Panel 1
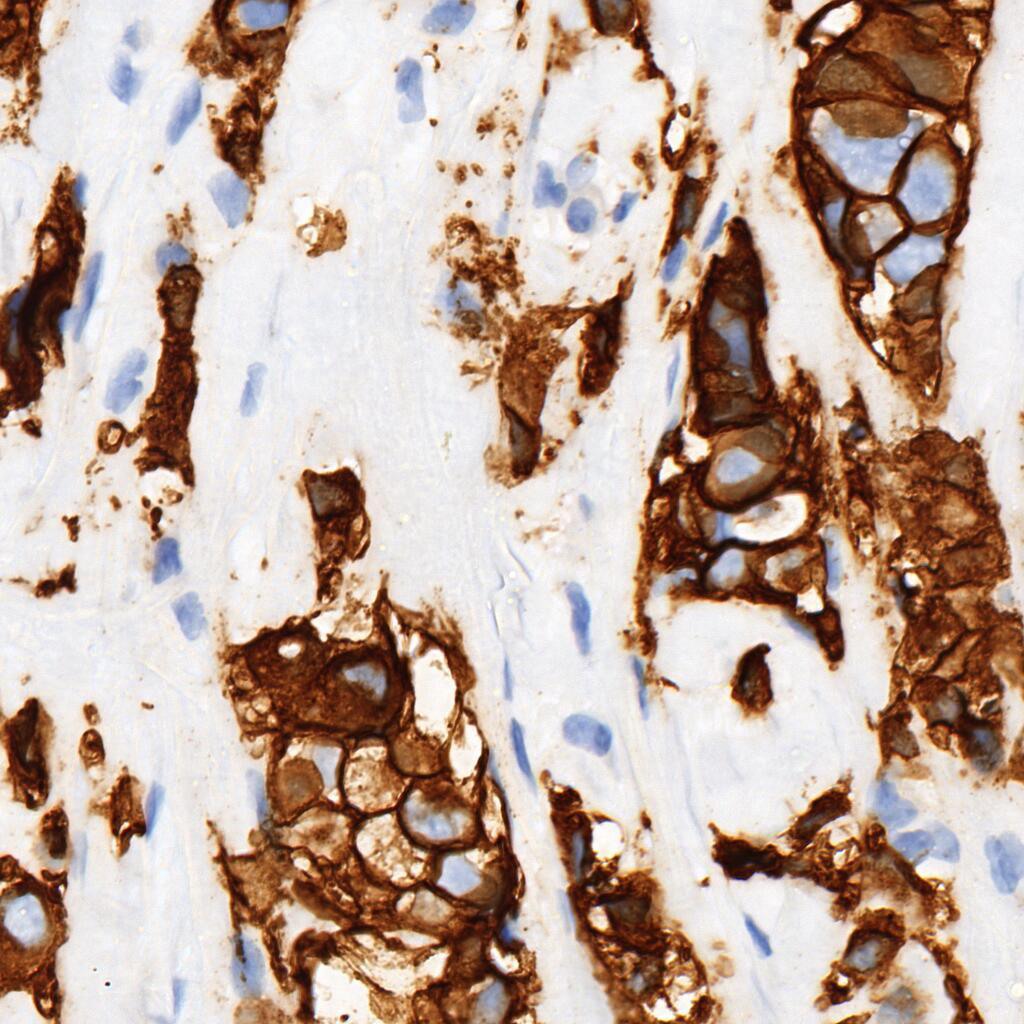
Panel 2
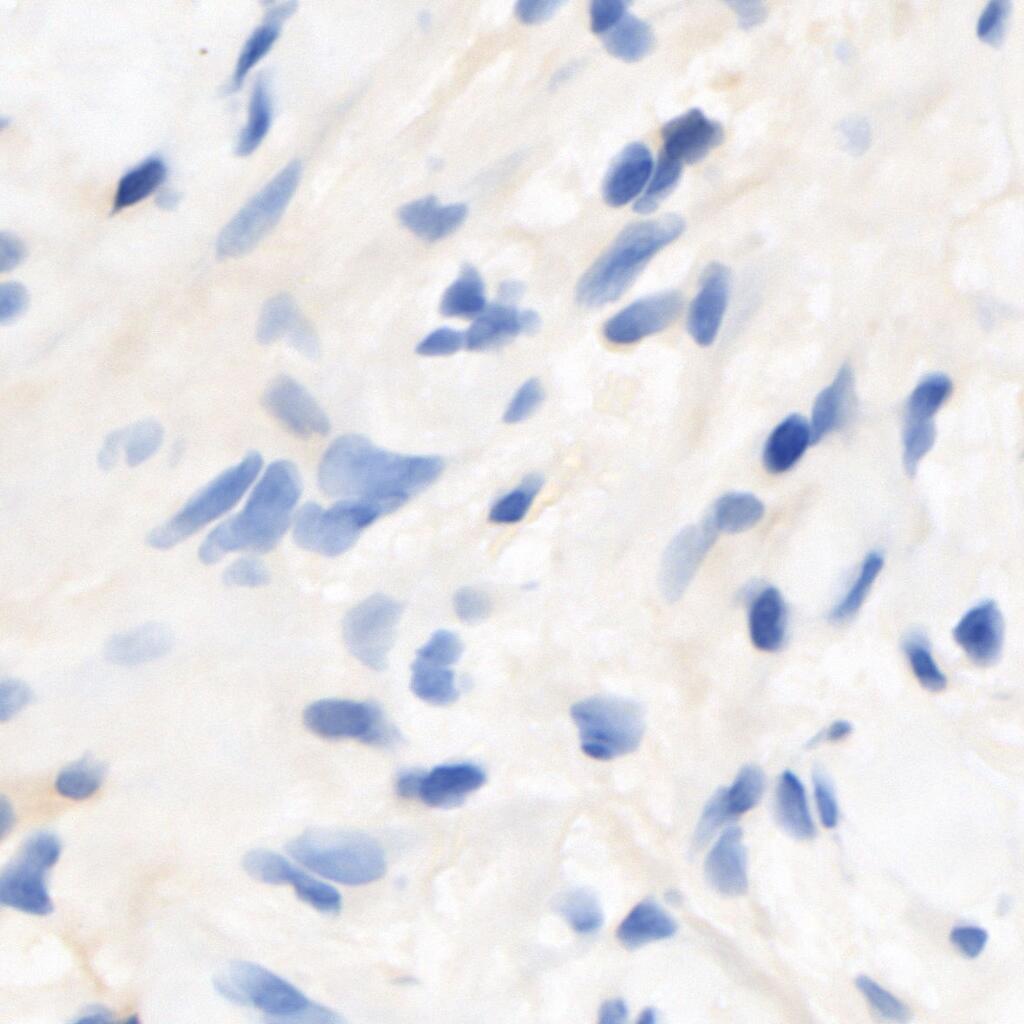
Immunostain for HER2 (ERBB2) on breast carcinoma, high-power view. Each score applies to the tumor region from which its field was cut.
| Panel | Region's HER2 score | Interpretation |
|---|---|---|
| 1 | 3+ | positive |
| 2 | 0 | negative |